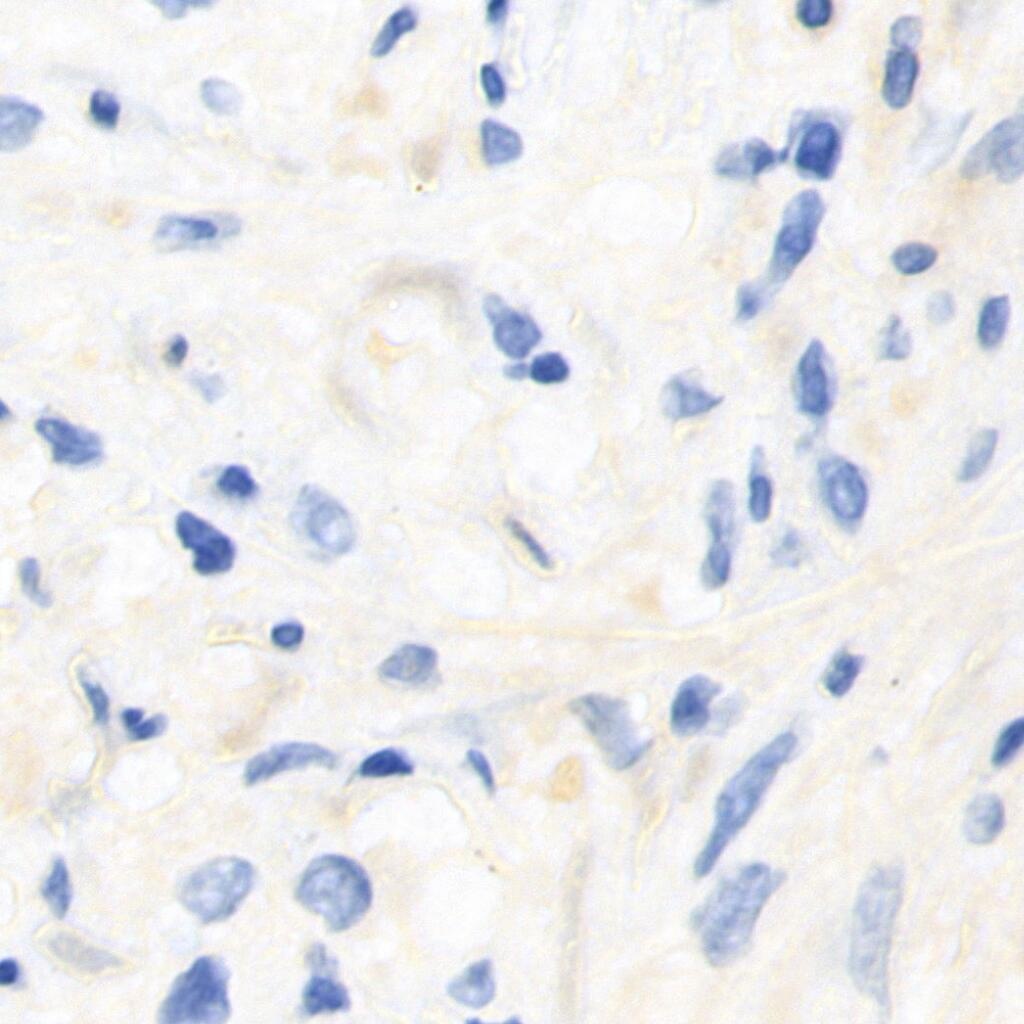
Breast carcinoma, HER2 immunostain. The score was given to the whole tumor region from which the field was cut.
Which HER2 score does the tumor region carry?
The region is negative for HER2 by immunohistochemistry (score 0).